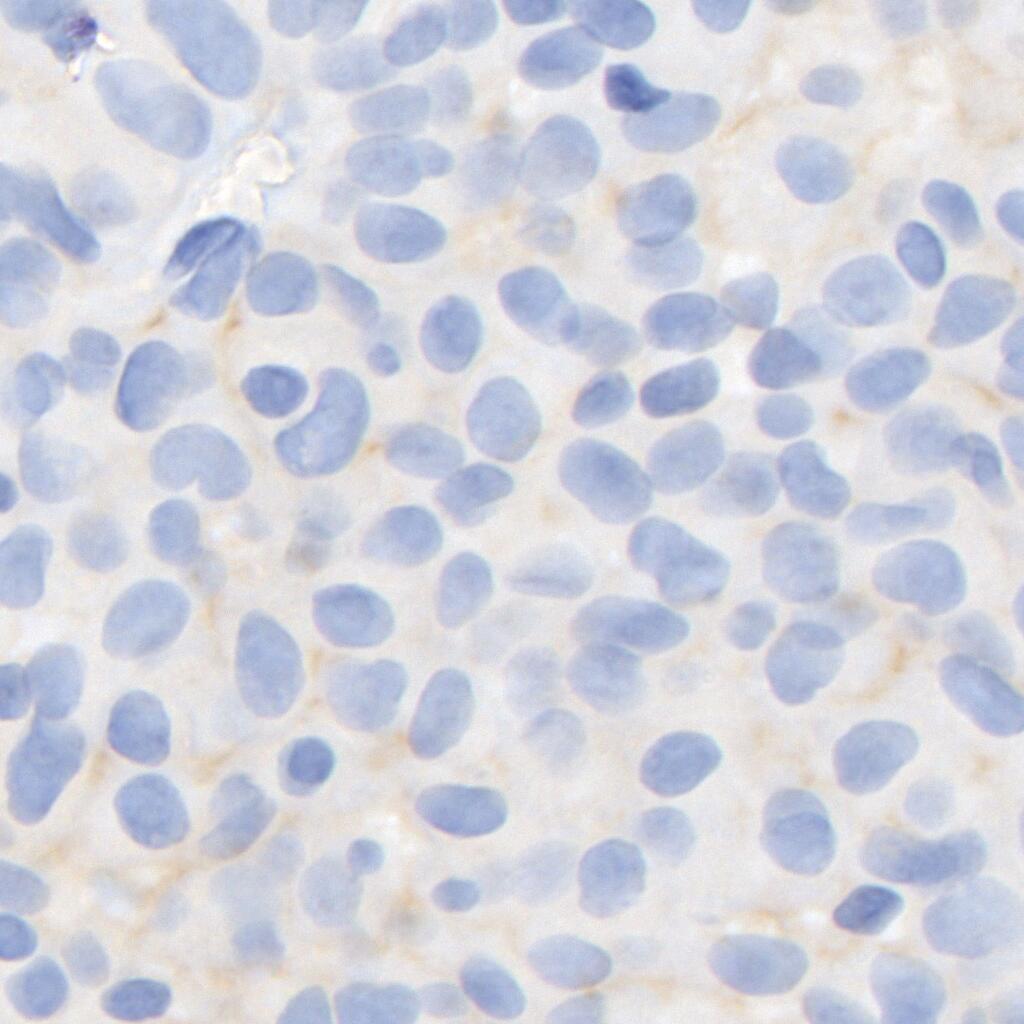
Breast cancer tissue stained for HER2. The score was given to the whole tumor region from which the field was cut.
The region scores 0, which is negative.